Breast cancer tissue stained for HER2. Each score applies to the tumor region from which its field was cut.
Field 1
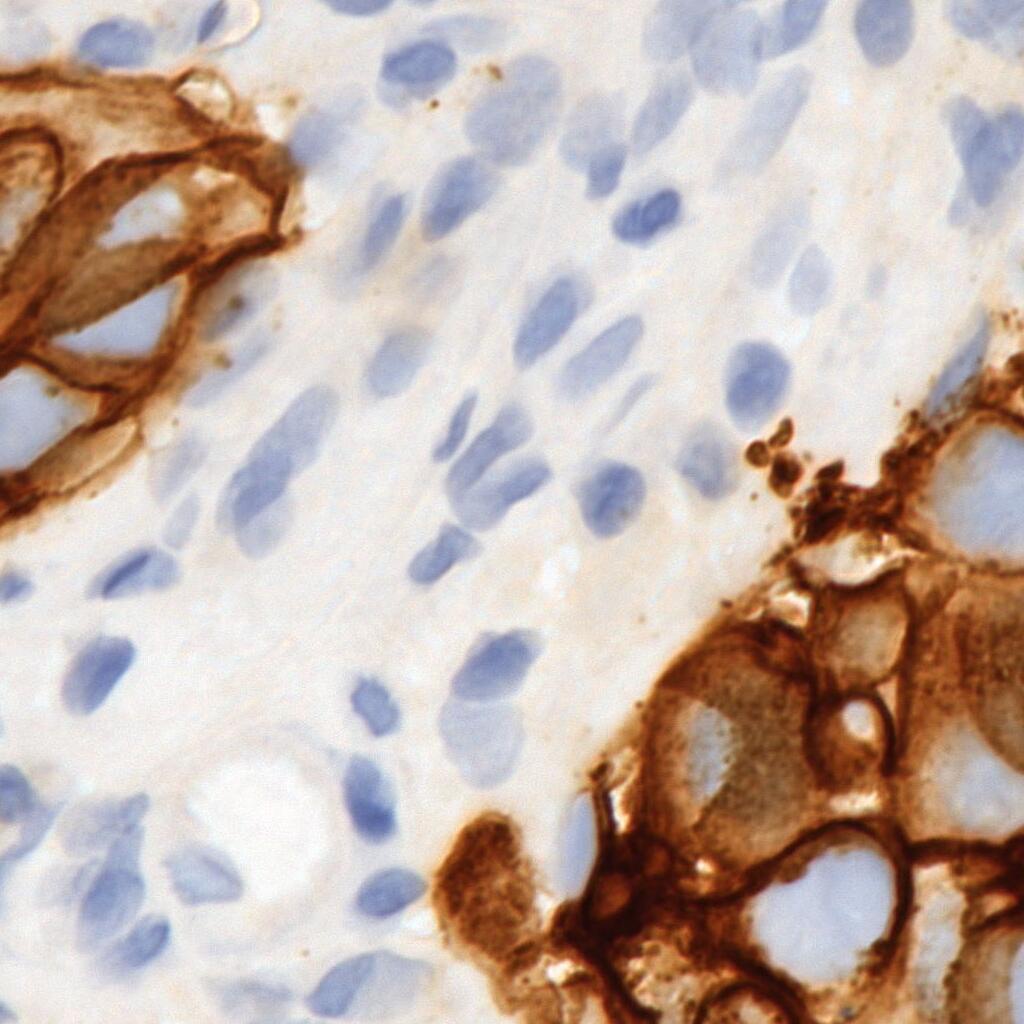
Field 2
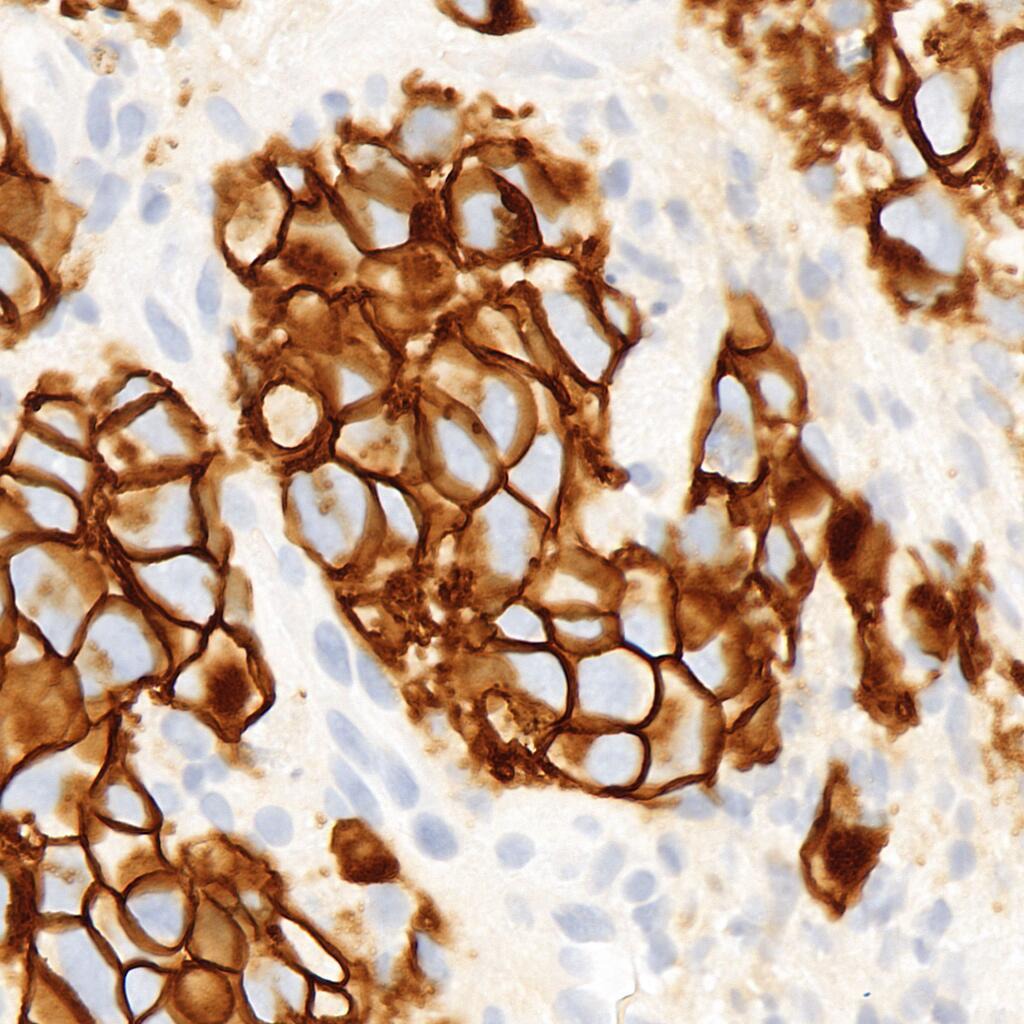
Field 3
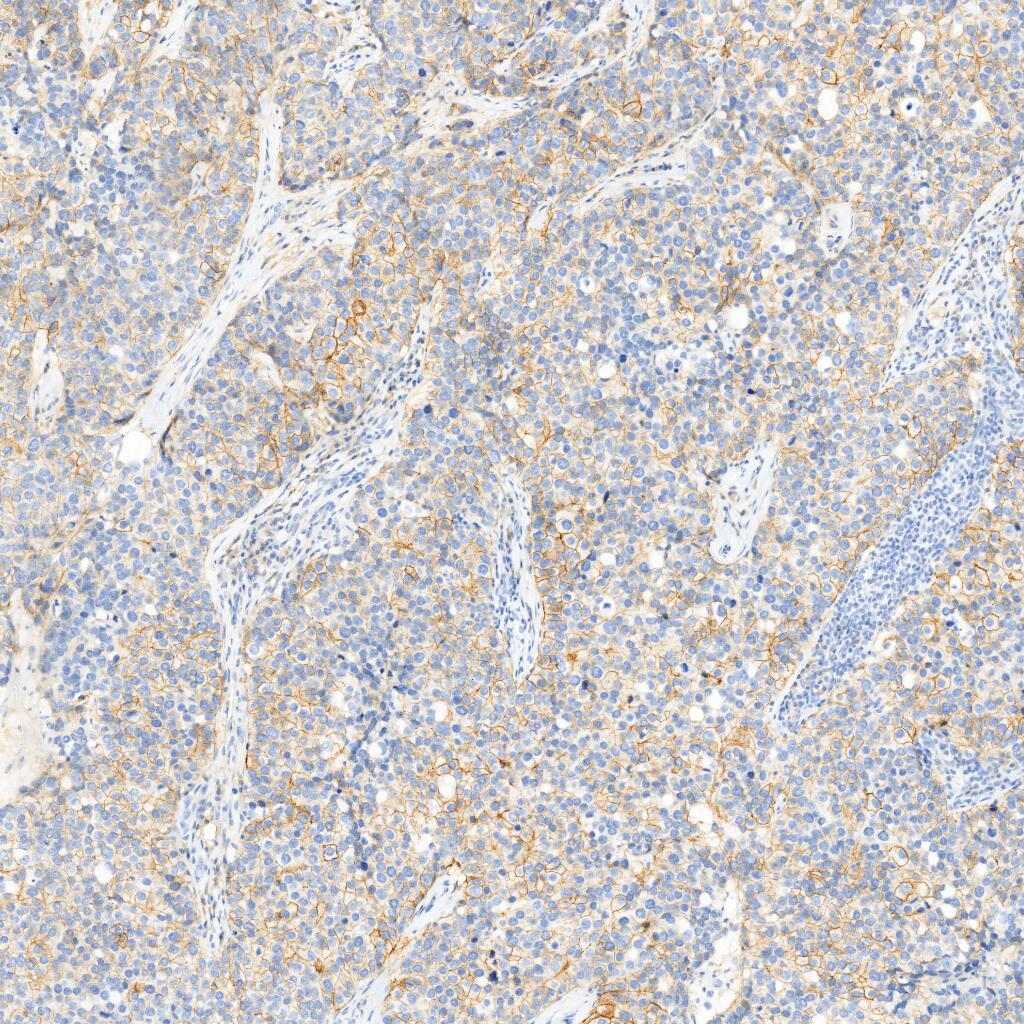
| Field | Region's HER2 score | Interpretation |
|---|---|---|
| 1 | 3+ | positive |
| 2 | 3+ | positive |
| 3 | 2+ | equivocal |